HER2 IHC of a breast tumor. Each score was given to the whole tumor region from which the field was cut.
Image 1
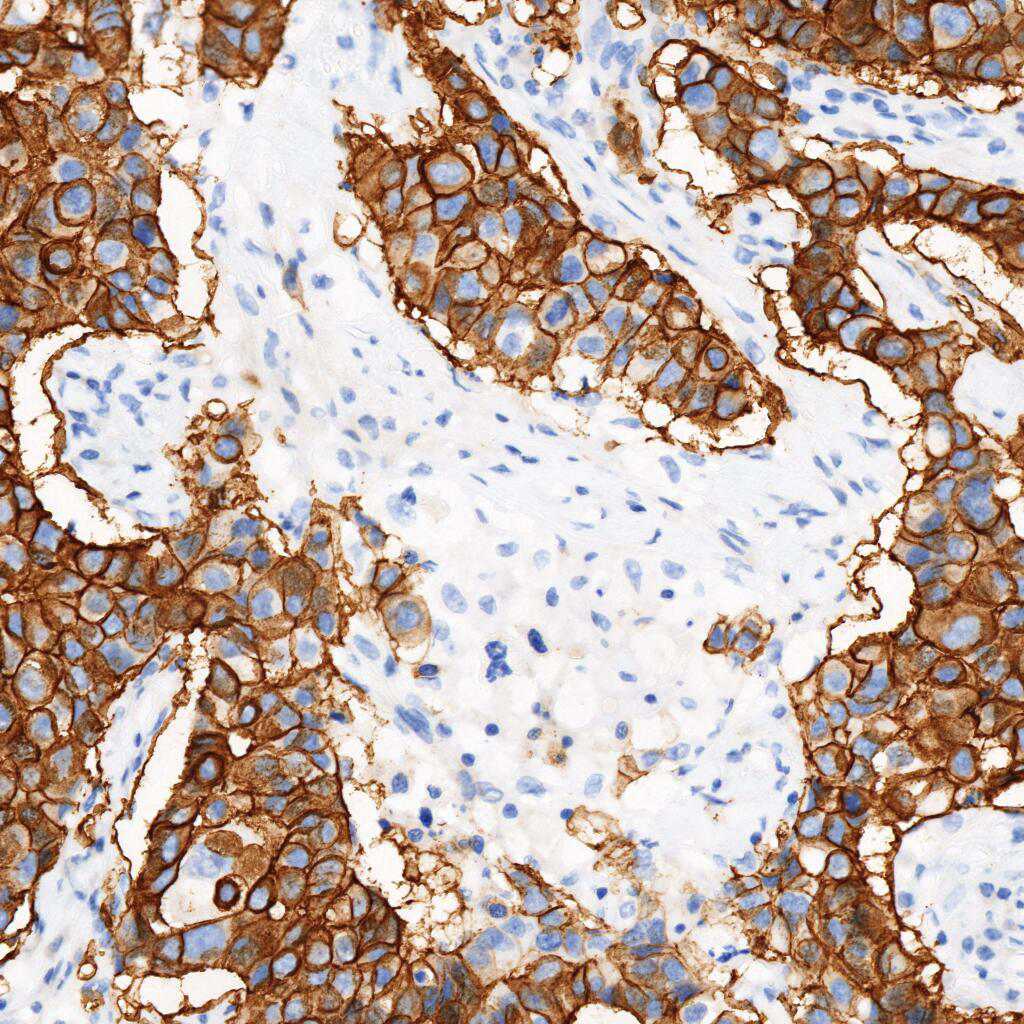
The region is positive for HER2 by immunohistochemistry (score 3+).
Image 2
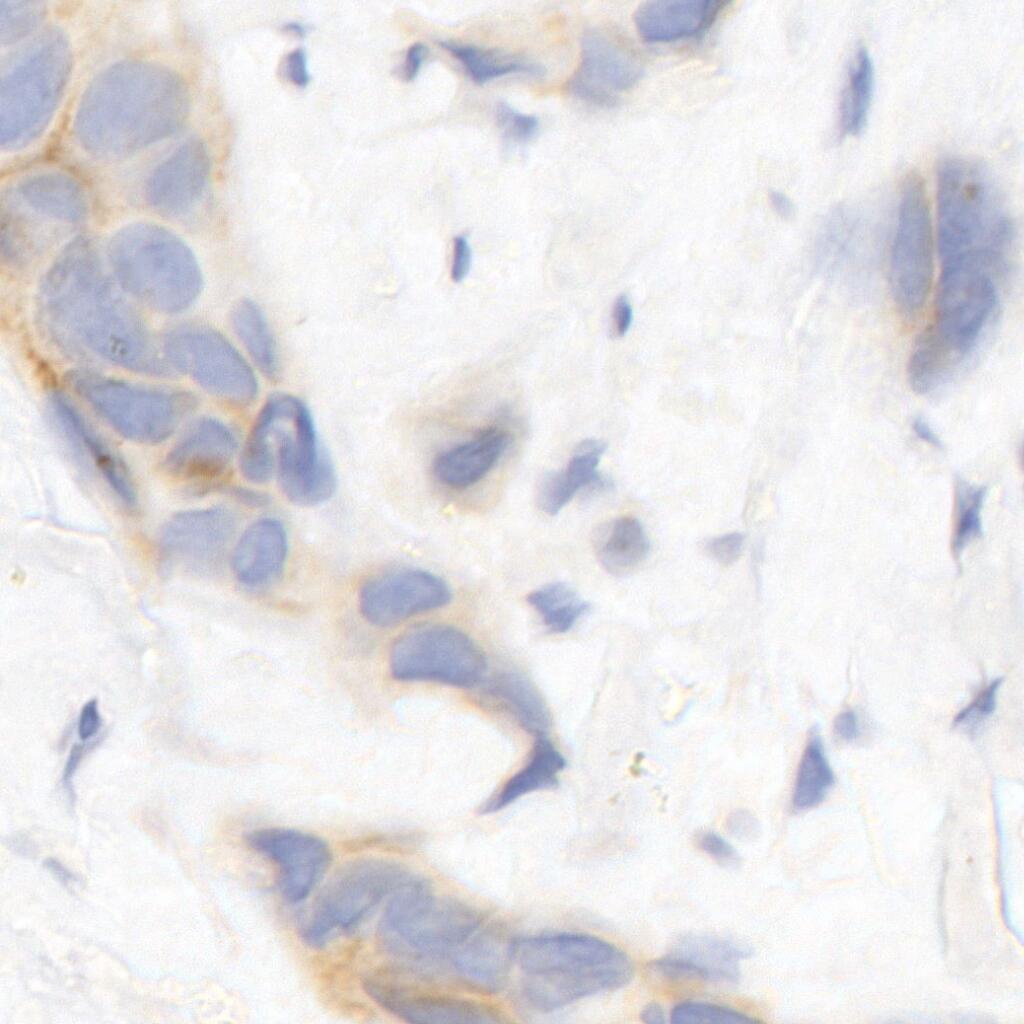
HER2 score of the region: 1+, negative.
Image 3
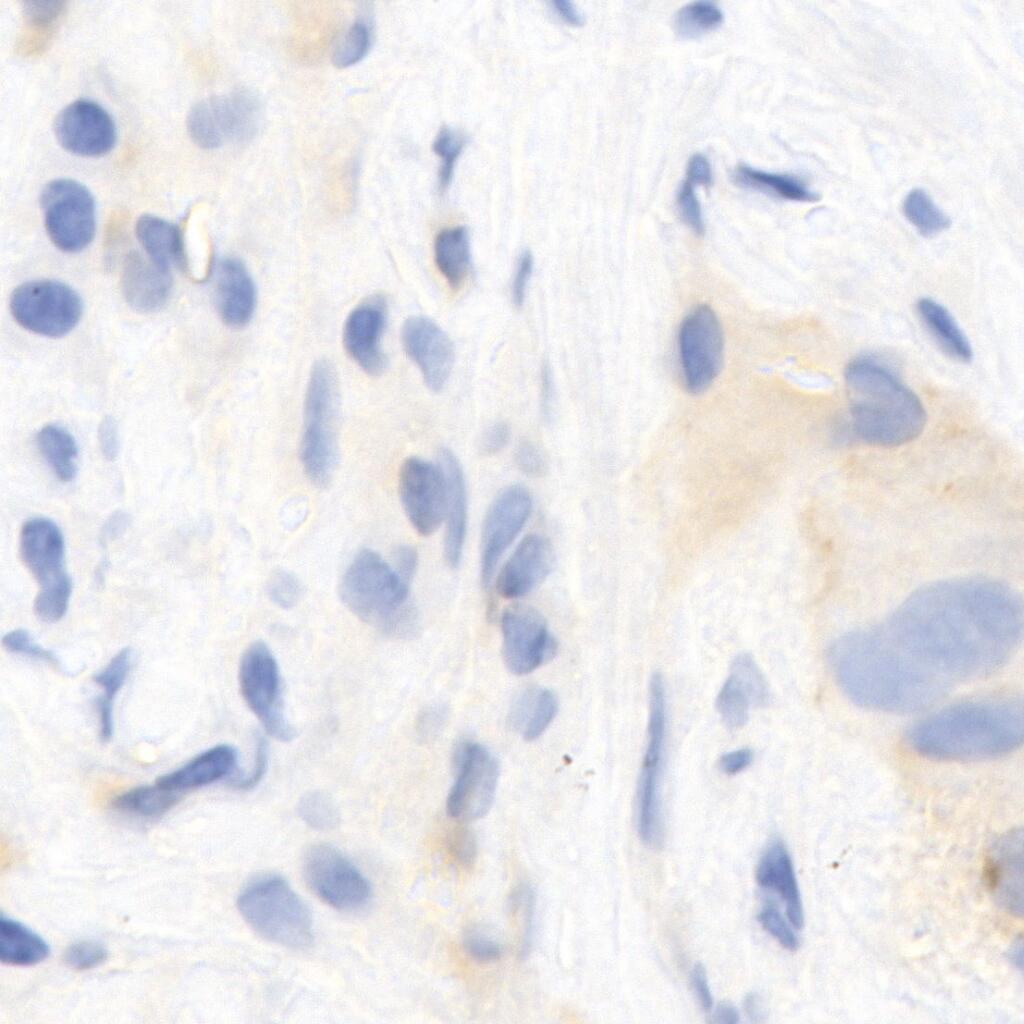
The region scores 0, which is negative.
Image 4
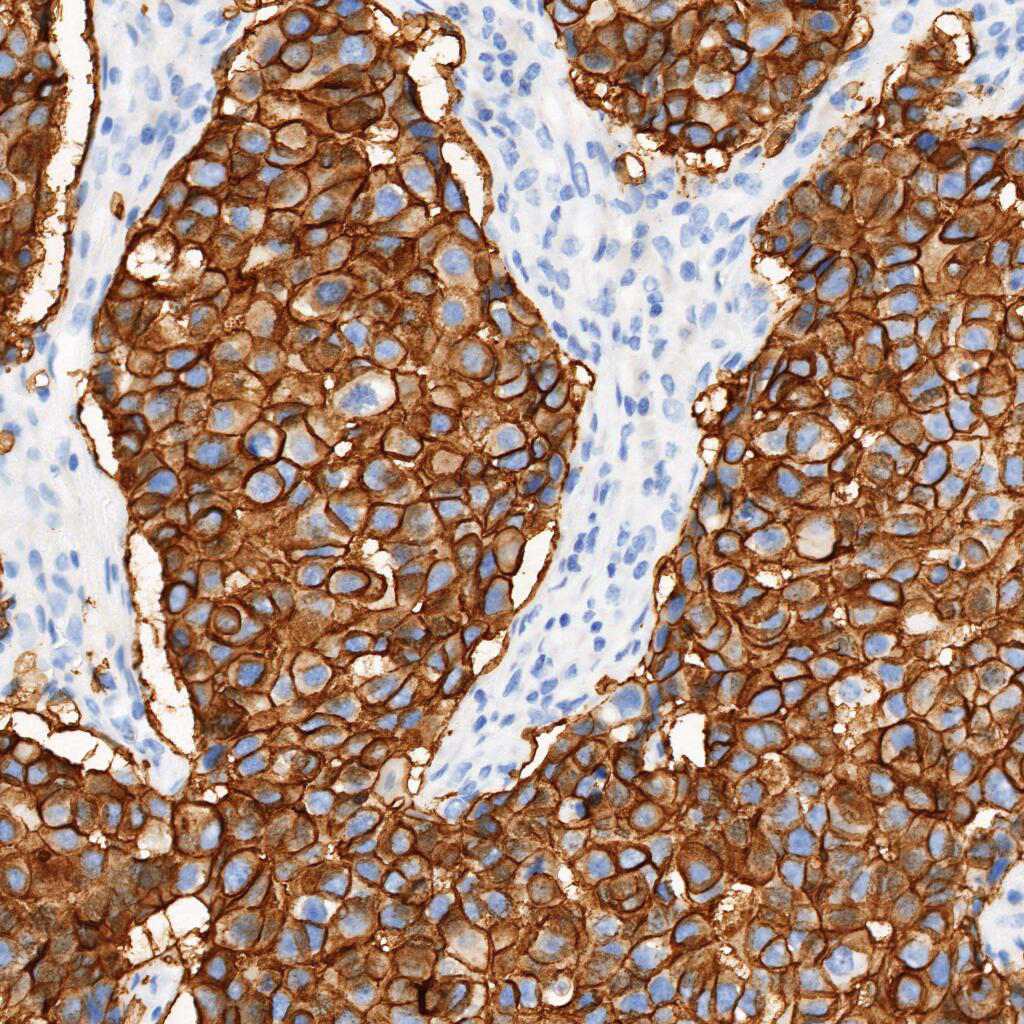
The region scores 3+, a score defined as intense, complete circumferential membrane staining in over 10% of tumor cells. The result is positive.